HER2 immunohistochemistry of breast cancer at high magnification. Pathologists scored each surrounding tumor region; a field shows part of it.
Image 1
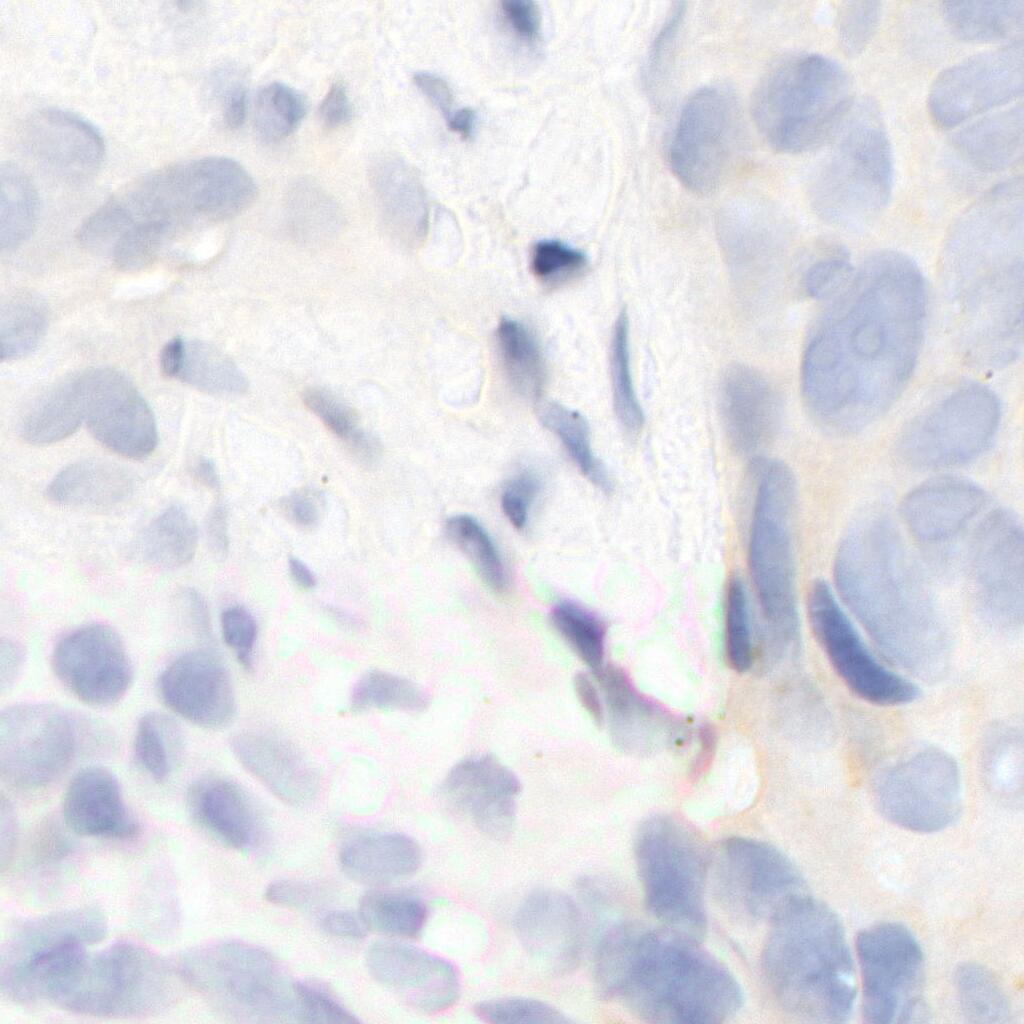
{"region_her2_score": "0", "interpretation": "negative"}
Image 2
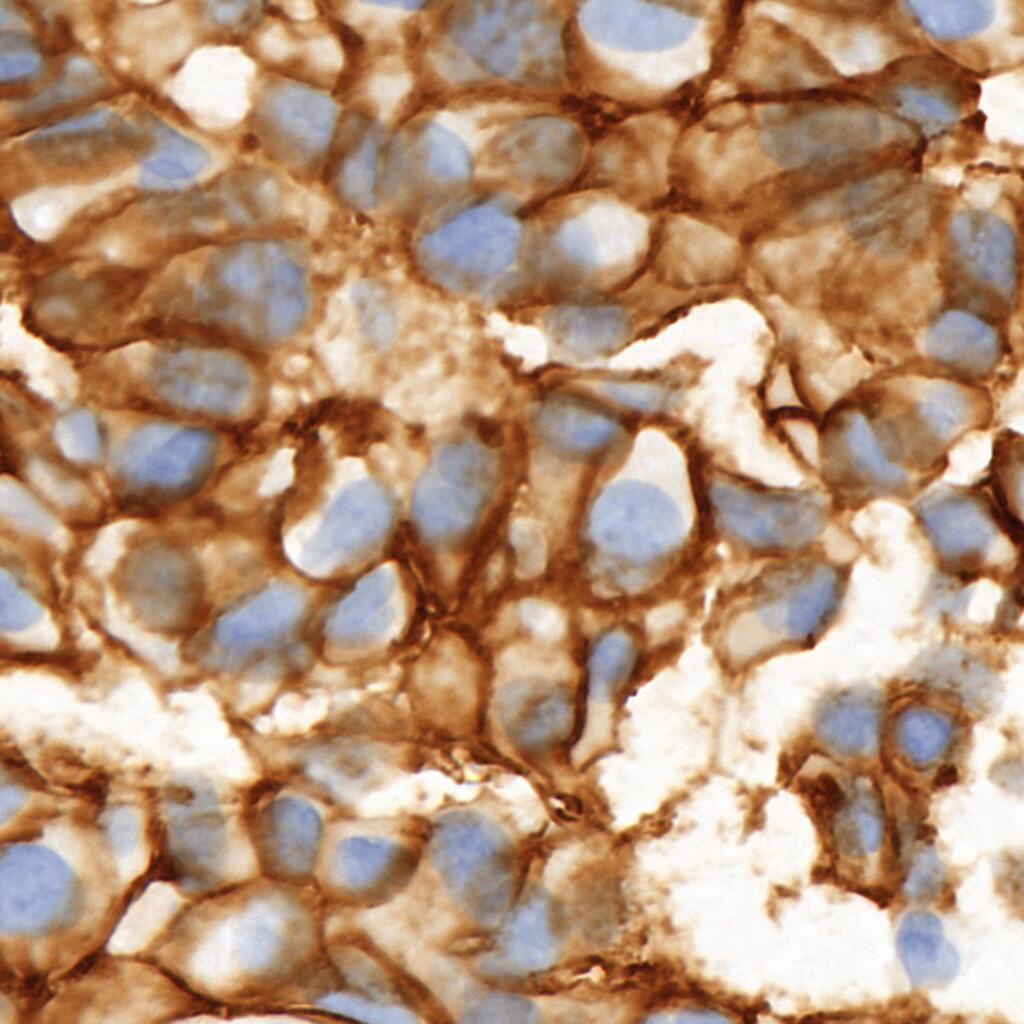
{"region_her2_ihc_score": "3+", "interpretation": "positive"}
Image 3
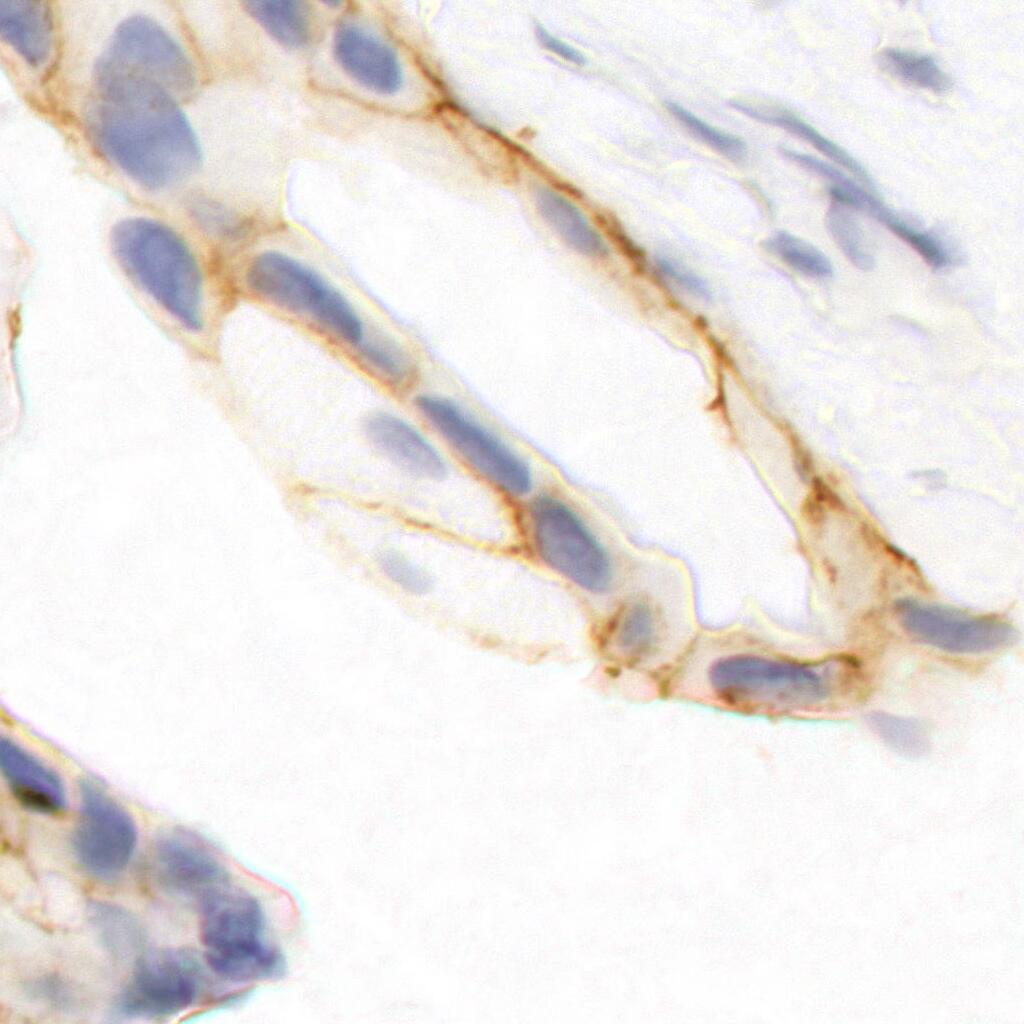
{"region_her2_score": "1+", "interpretation": "negative"}